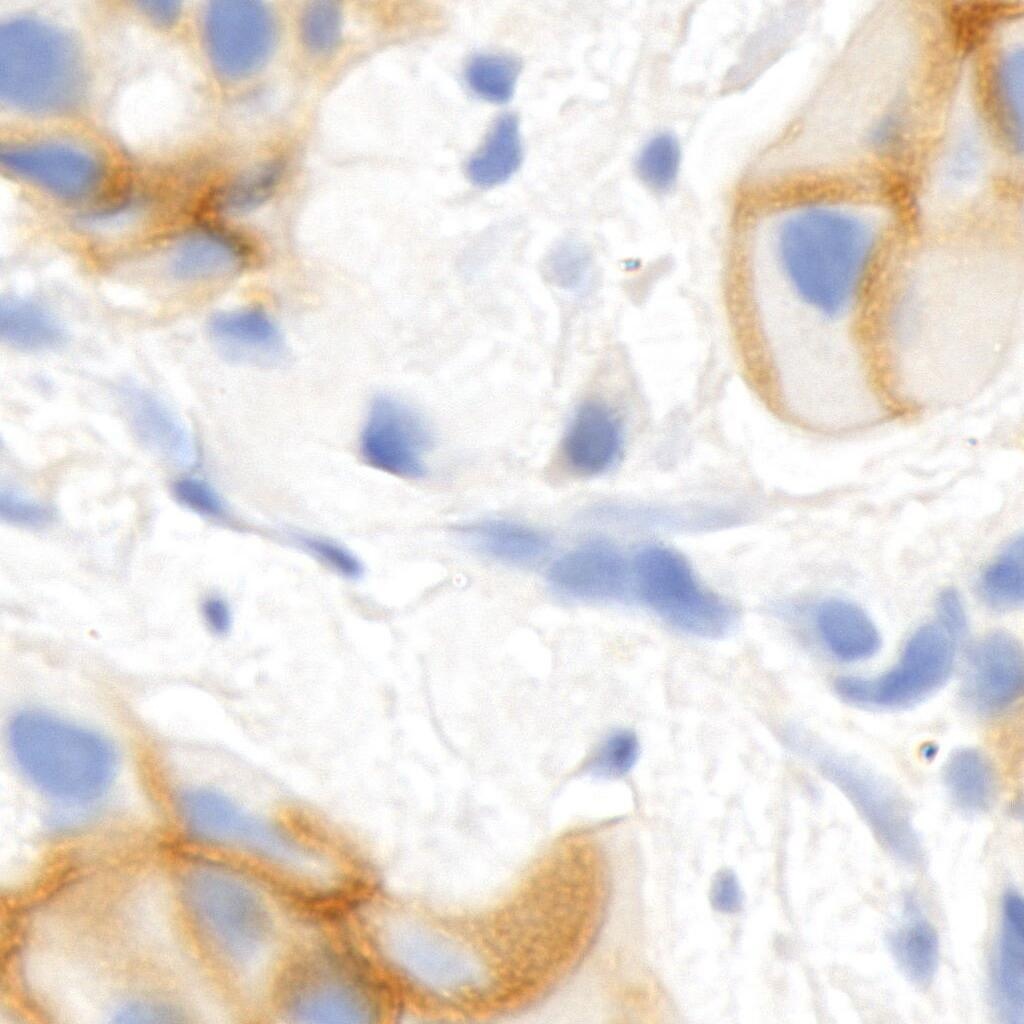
HER2 immunohistochemistry of breast cancer at high magnification.
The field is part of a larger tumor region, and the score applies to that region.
The region is equivocal for HER2 by immunohistochemistry (score 2+). One field does not decide a patient's score, which is read over all tumor cells in the specimen.